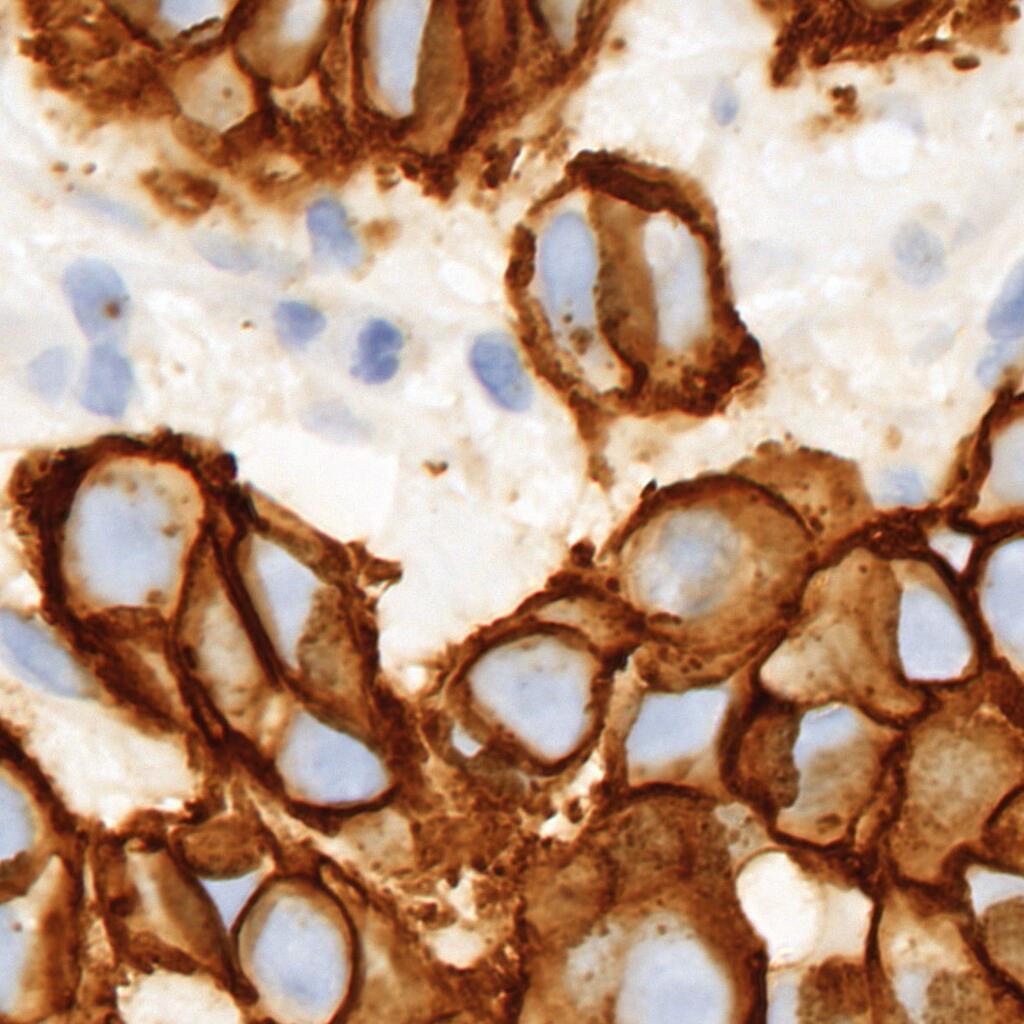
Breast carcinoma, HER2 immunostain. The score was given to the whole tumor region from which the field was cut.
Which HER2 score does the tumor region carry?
The region scores 3+, which is positive.